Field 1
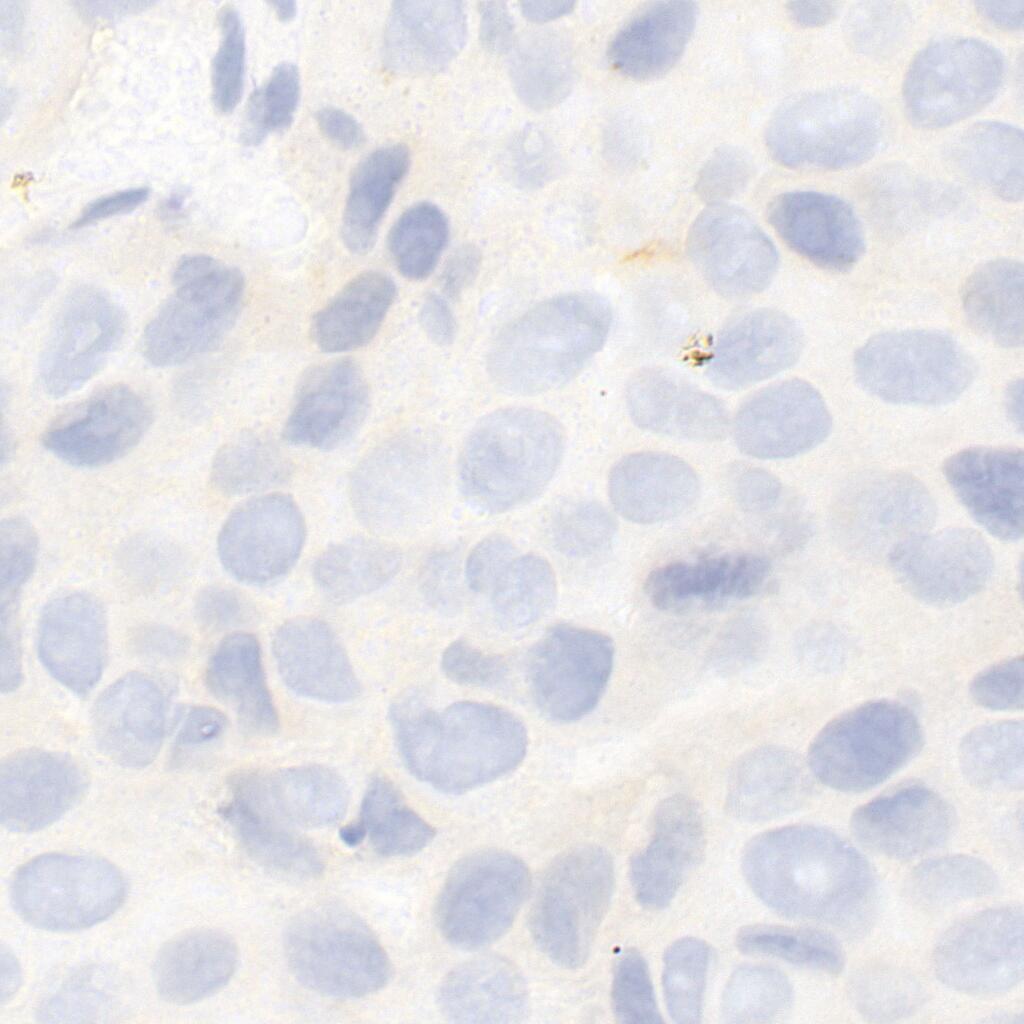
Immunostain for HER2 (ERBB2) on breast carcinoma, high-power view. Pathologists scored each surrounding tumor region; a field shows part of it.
{"region_her2_score": "0", "interpretation": "negative"}
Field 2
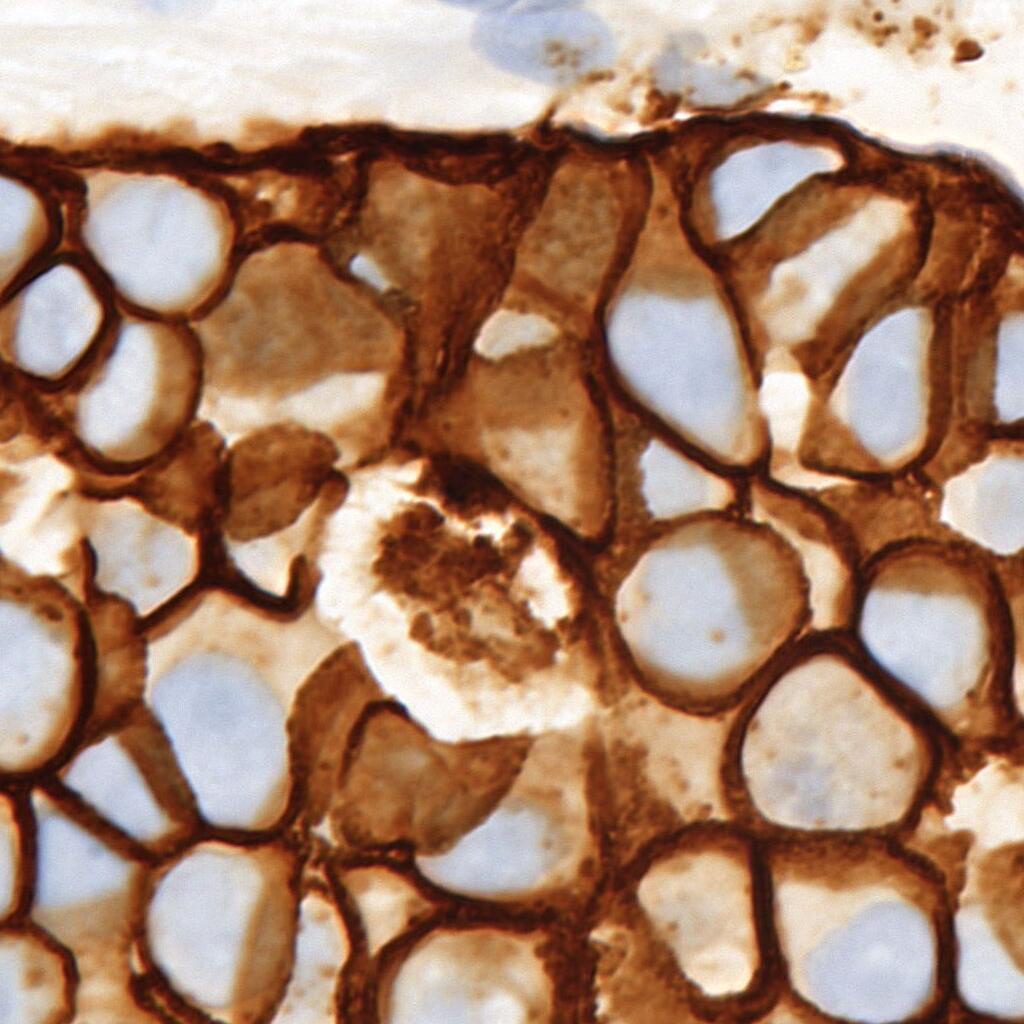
{"region_her2_ihc_score": "3+", "interpretation": "positive"}
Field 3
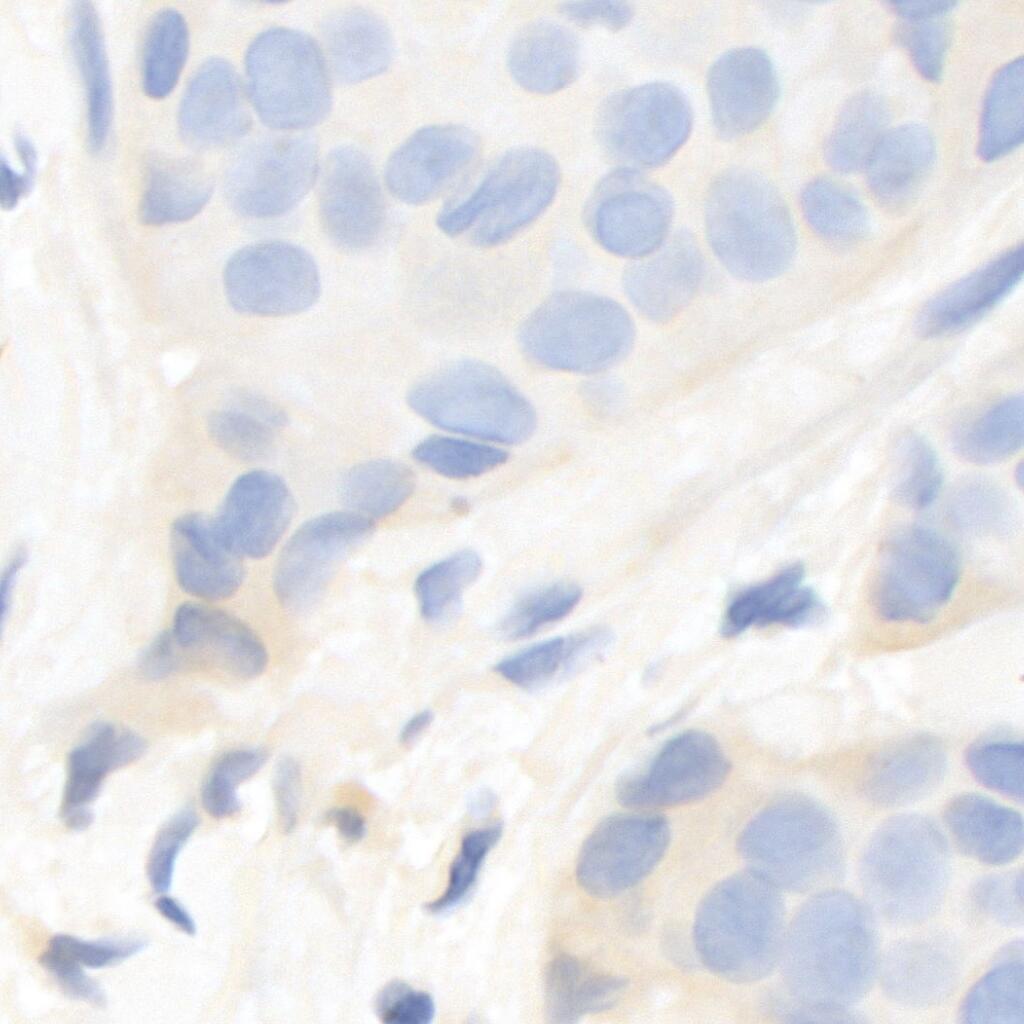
{"region_her2_score": "0", "interpretation": "negative"}